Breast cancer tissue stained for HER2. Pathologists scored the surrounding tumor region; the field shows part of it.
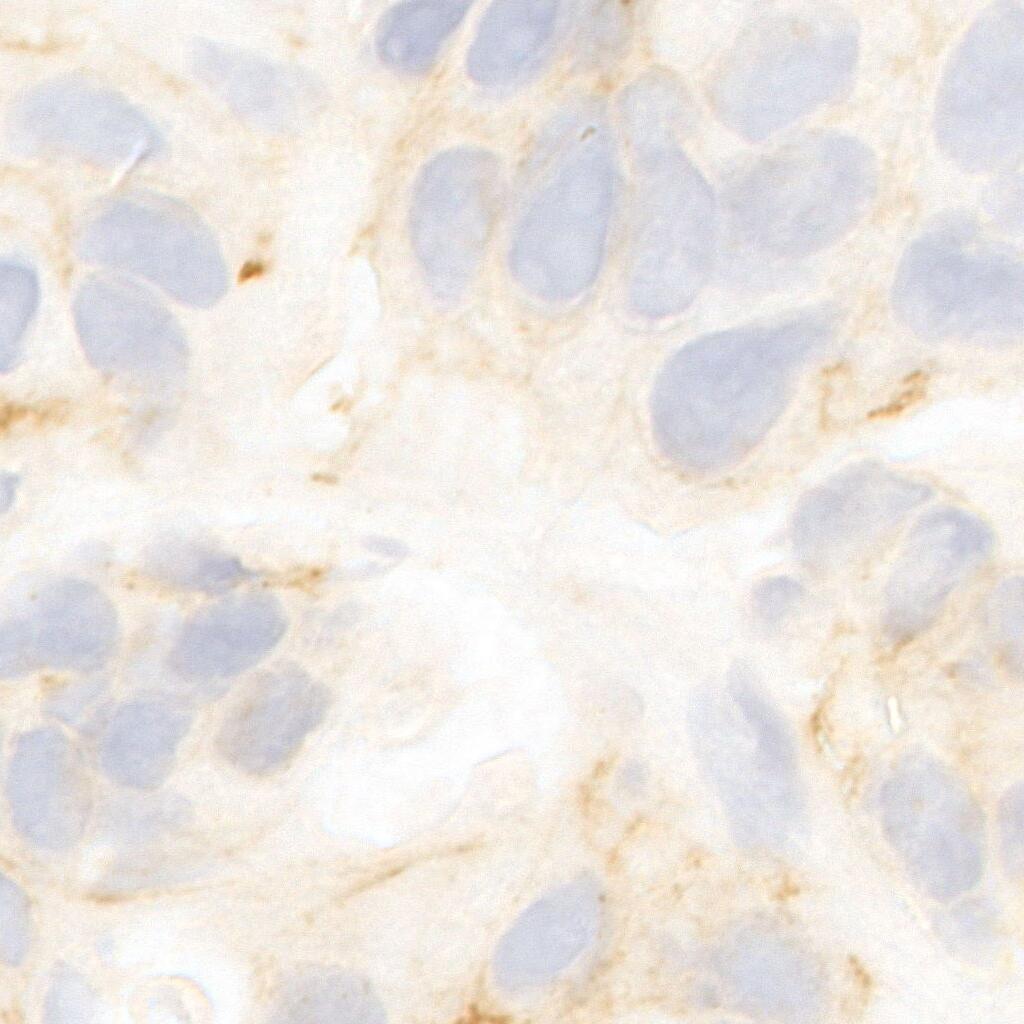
HER2 score of the region: 1+
Interpretation: negative